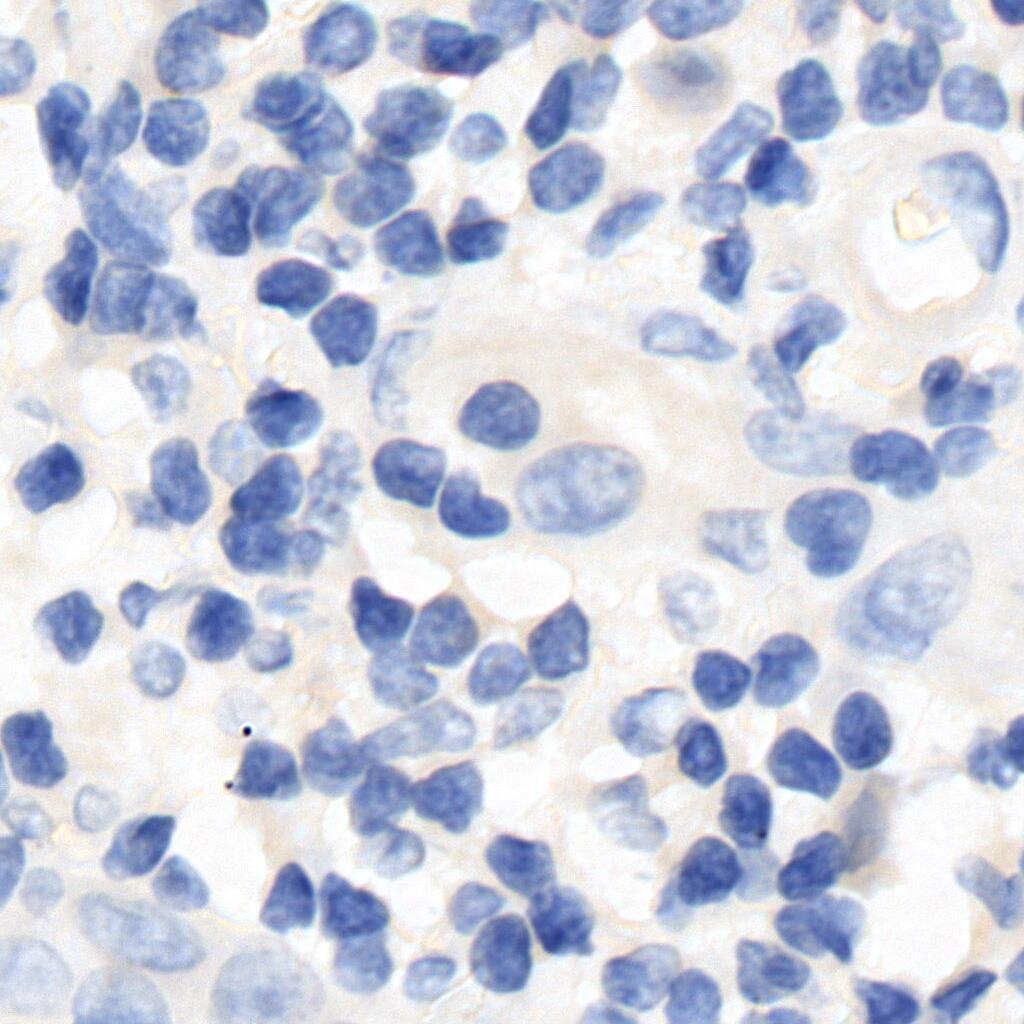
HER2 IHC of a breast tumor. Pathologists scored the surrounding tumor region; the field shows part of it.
Region's HER2 IHC score: 0
Interpretation: negative